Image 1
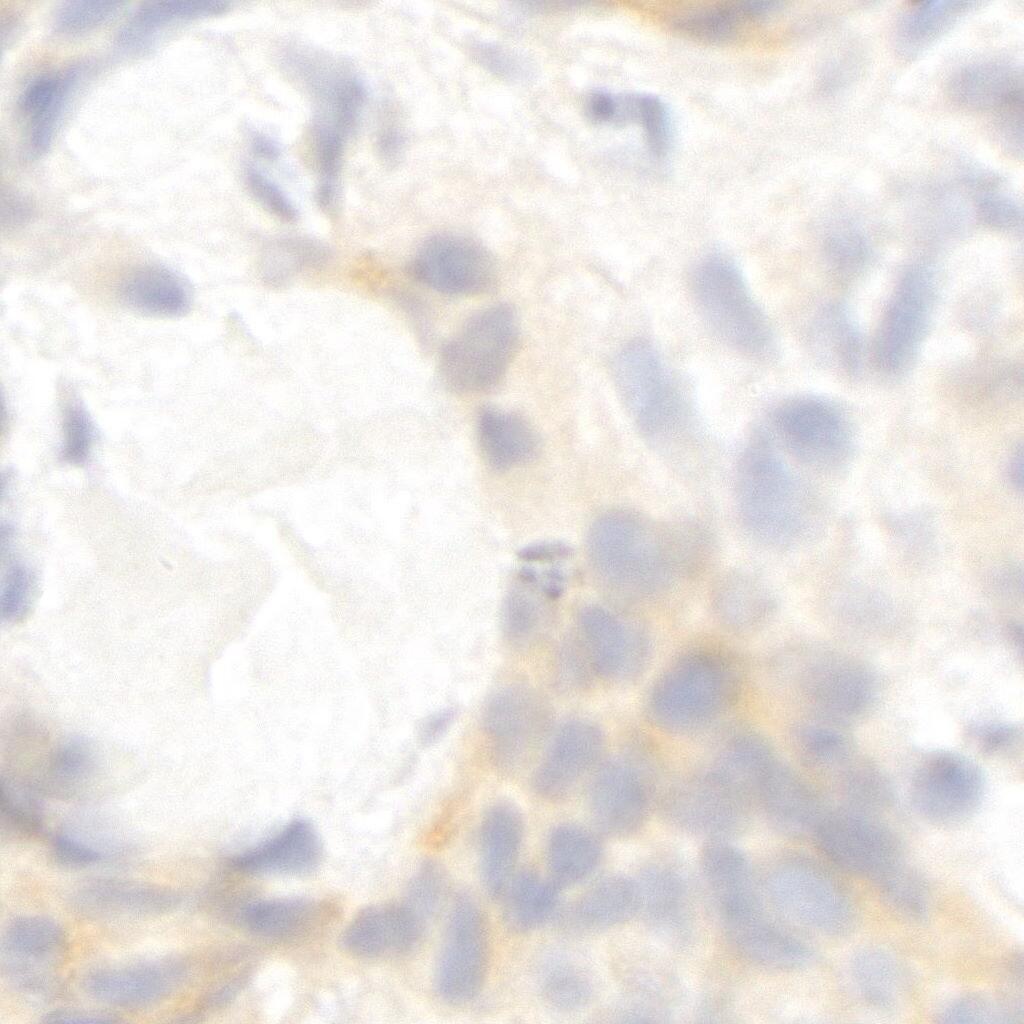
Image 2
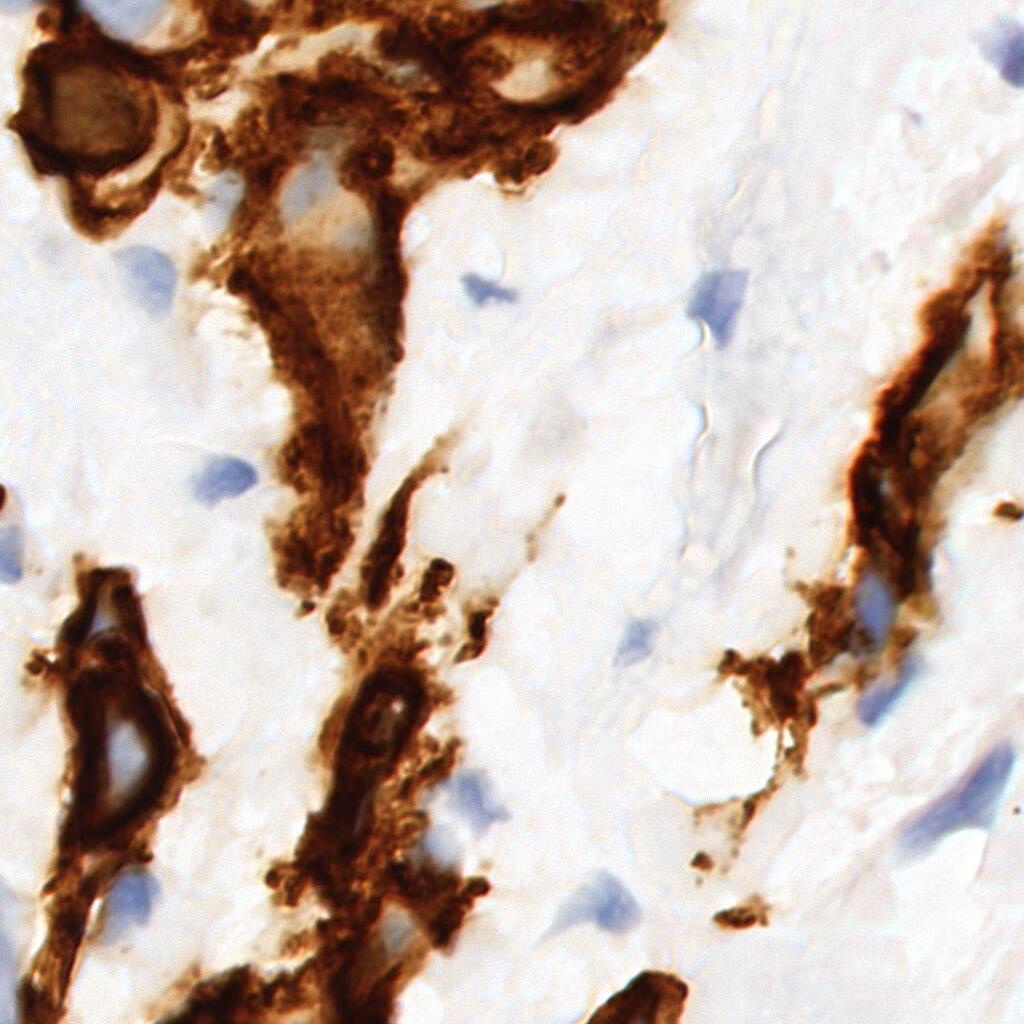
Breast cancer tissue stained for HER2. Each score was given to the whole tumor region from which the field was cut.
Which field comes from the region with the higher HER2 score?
The region of Image 2 (3+) scores higher than the region of Image 1 (0).
Image 1: negative.
Image 2: positive.